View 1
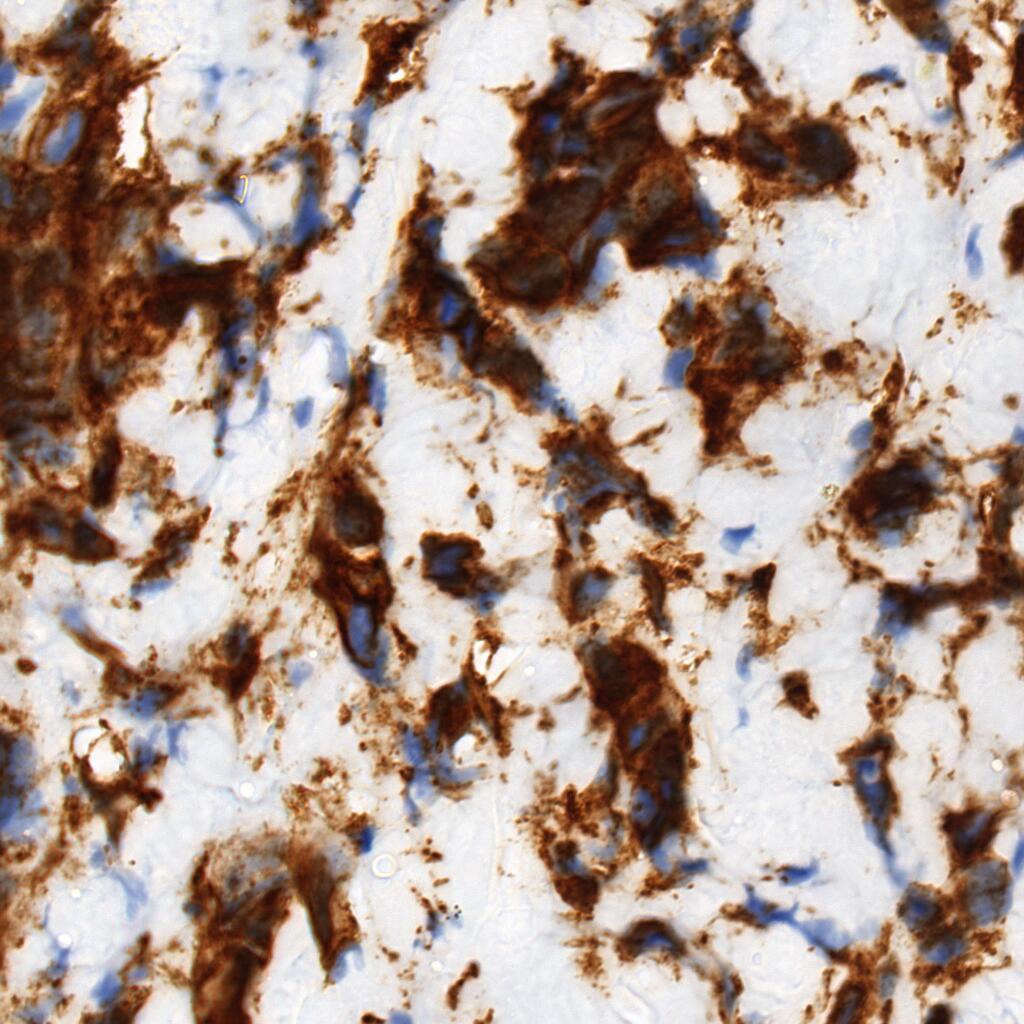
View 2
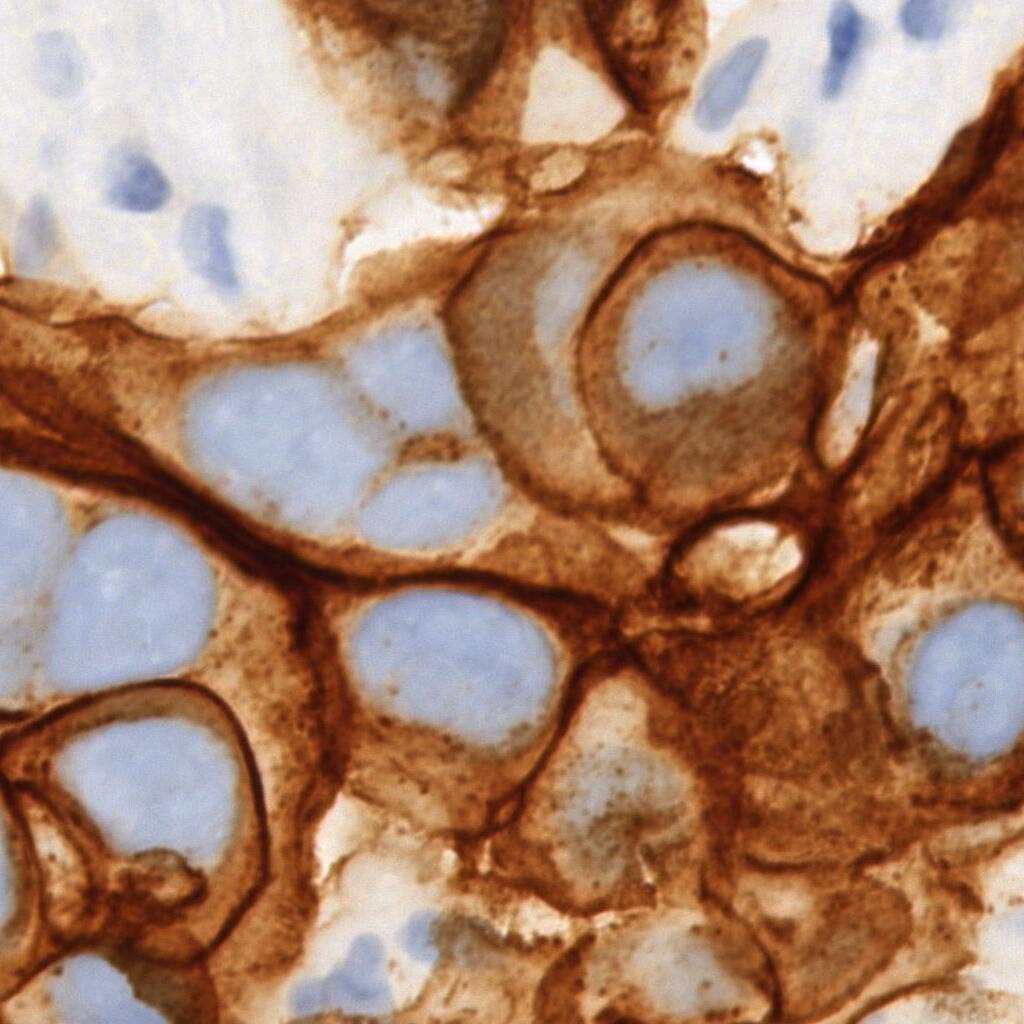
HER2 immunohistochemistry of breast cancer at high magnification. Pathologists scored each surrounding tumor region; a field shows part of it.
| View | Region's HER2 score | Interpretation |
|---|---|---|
| 1 | 3+ | positive |
| 2 | 3+ | positive |